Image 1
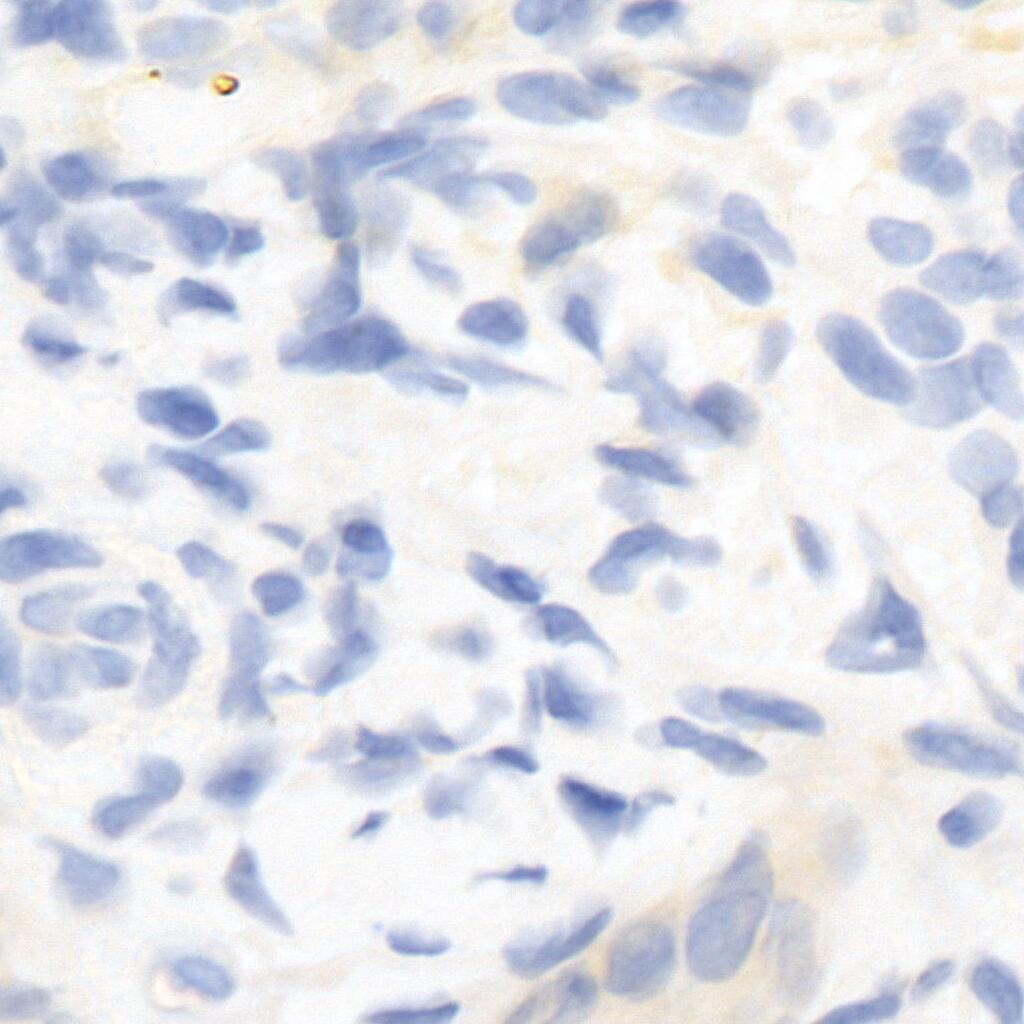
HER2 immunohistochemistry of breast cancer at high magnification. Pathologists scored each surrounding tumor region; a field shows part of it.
The region scores 0, which is negative.
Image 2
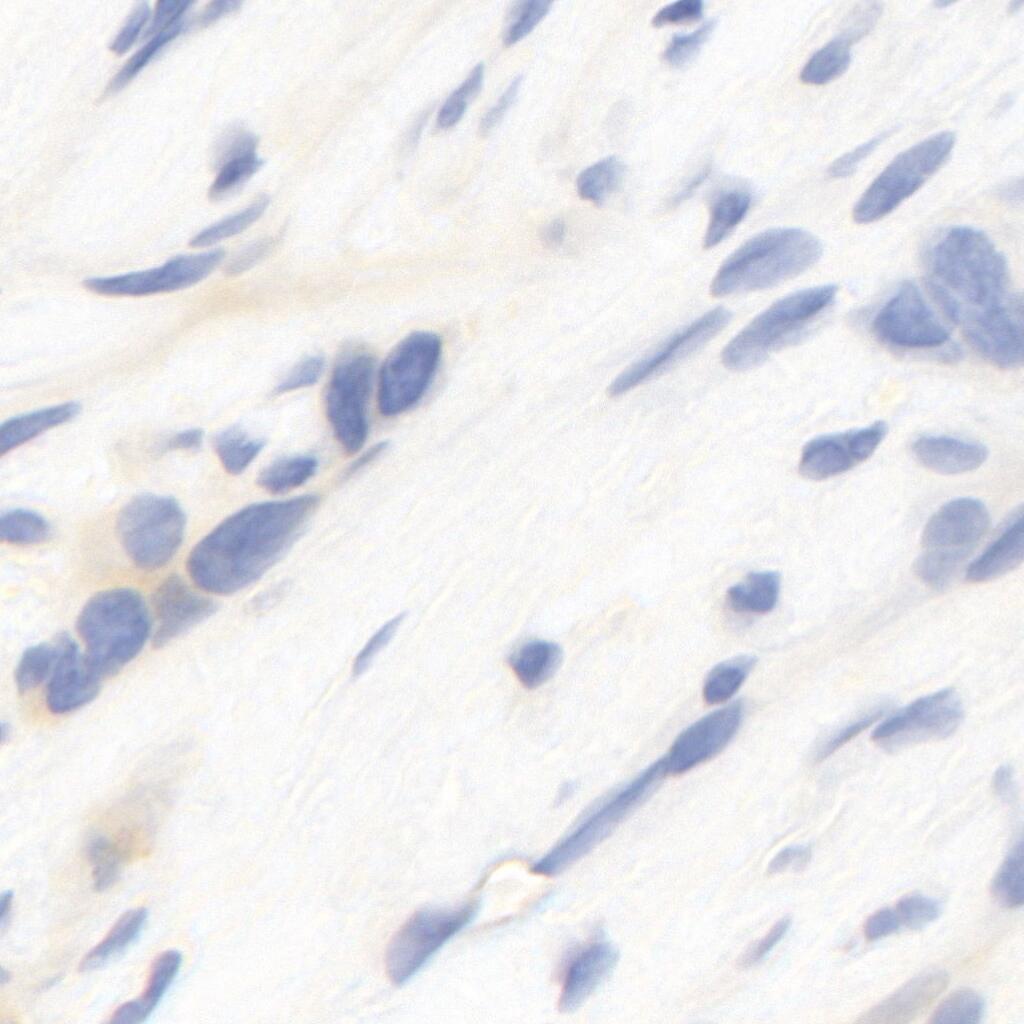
The region scores 0, which is negative.
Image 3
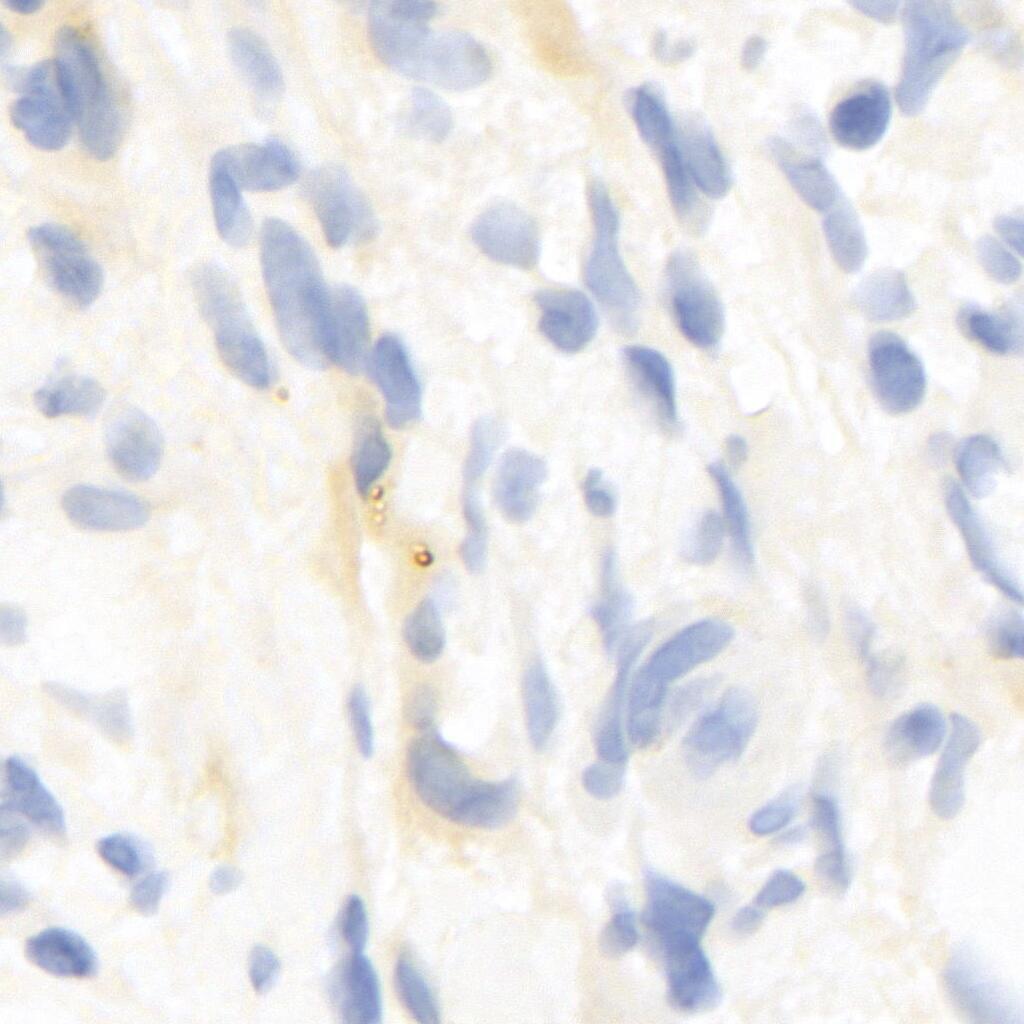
The region scores 0, which is negative.
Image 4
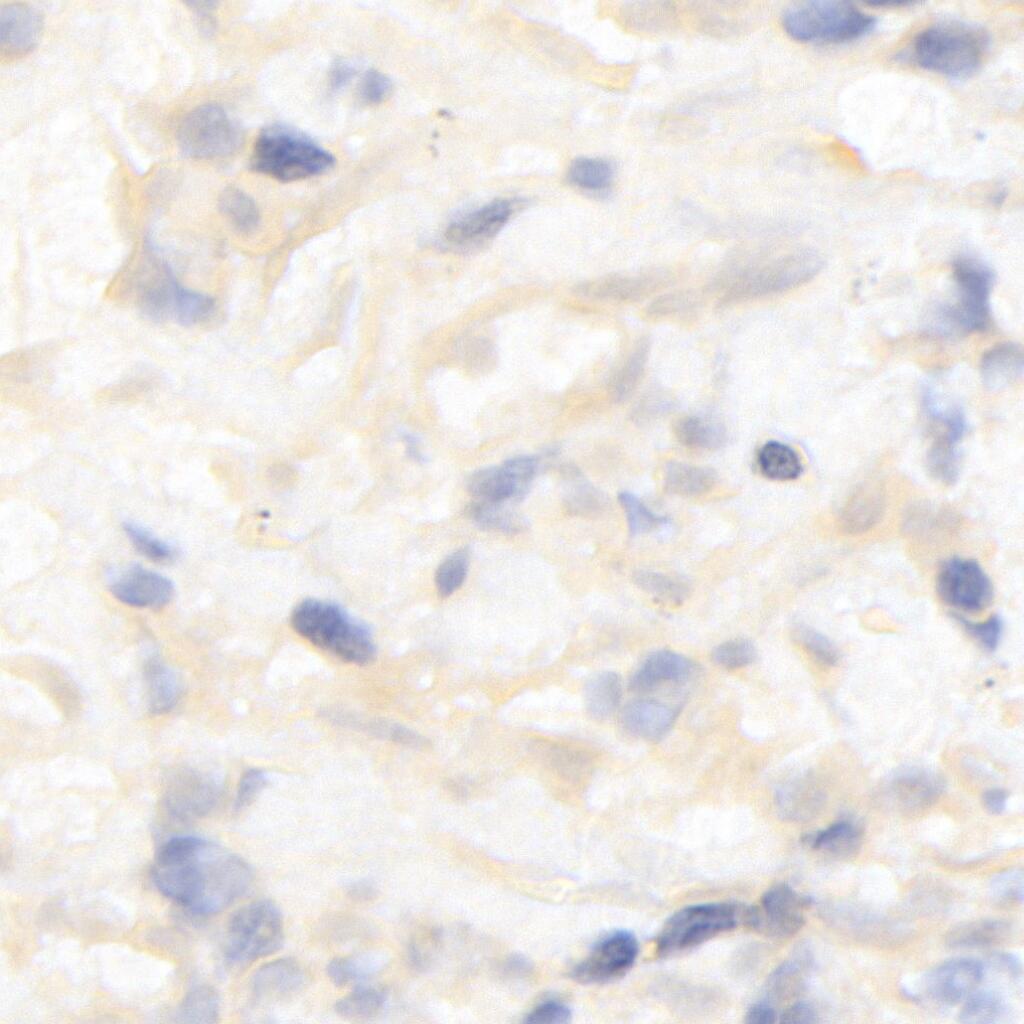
IHC score of the tumor region: 0, negative.